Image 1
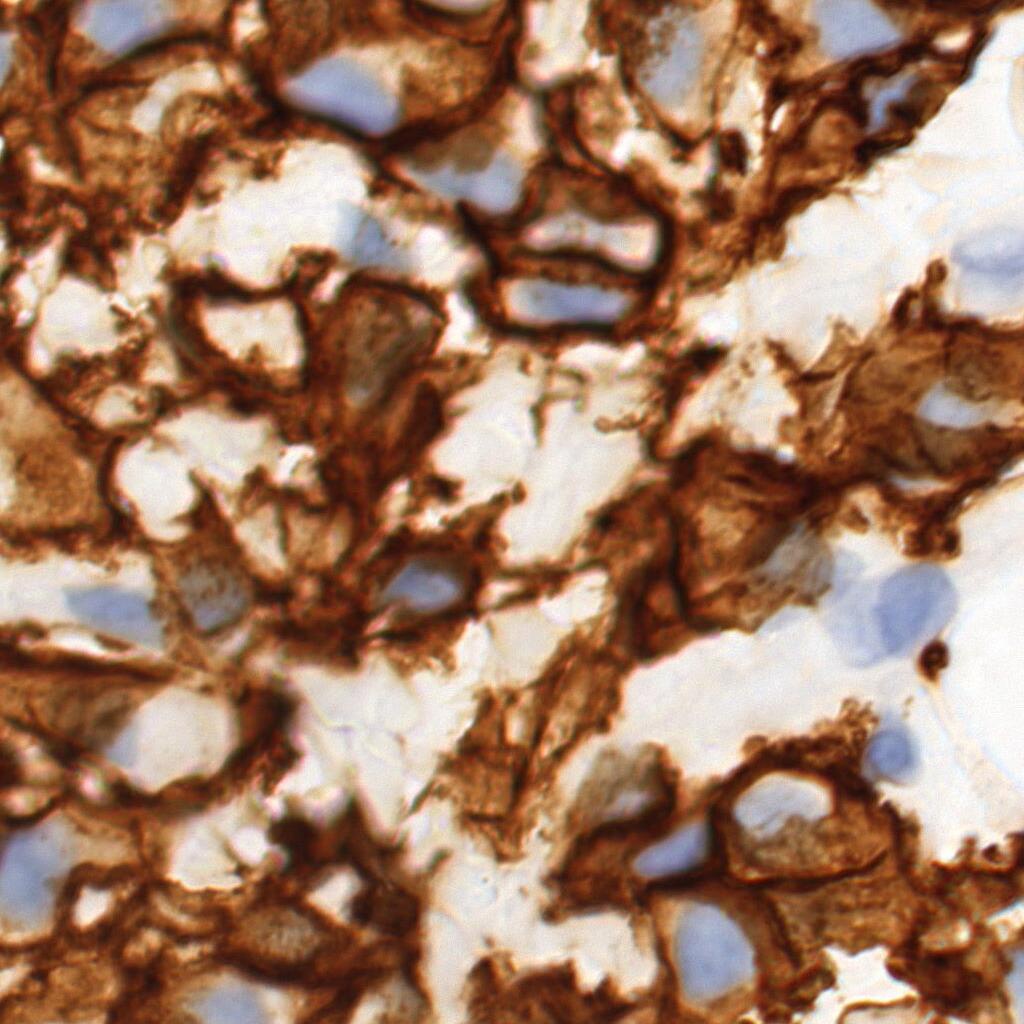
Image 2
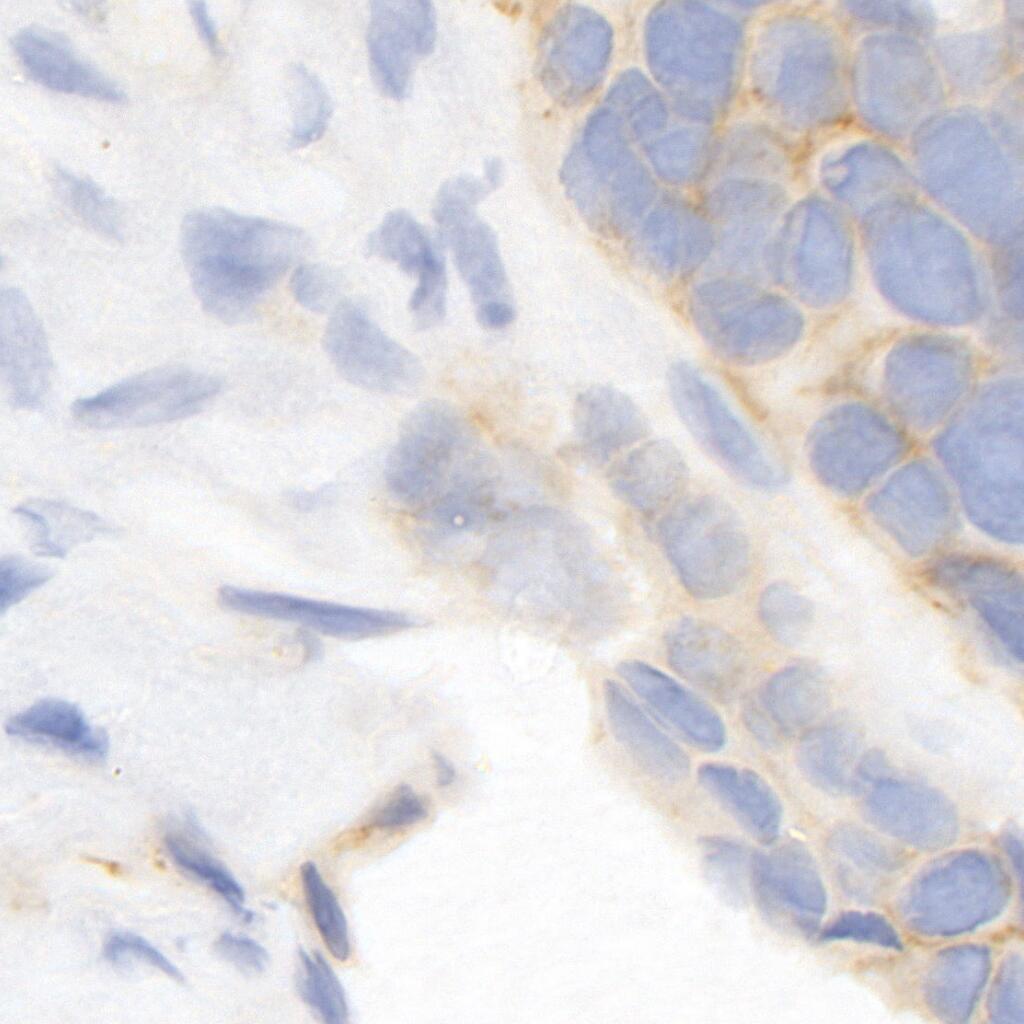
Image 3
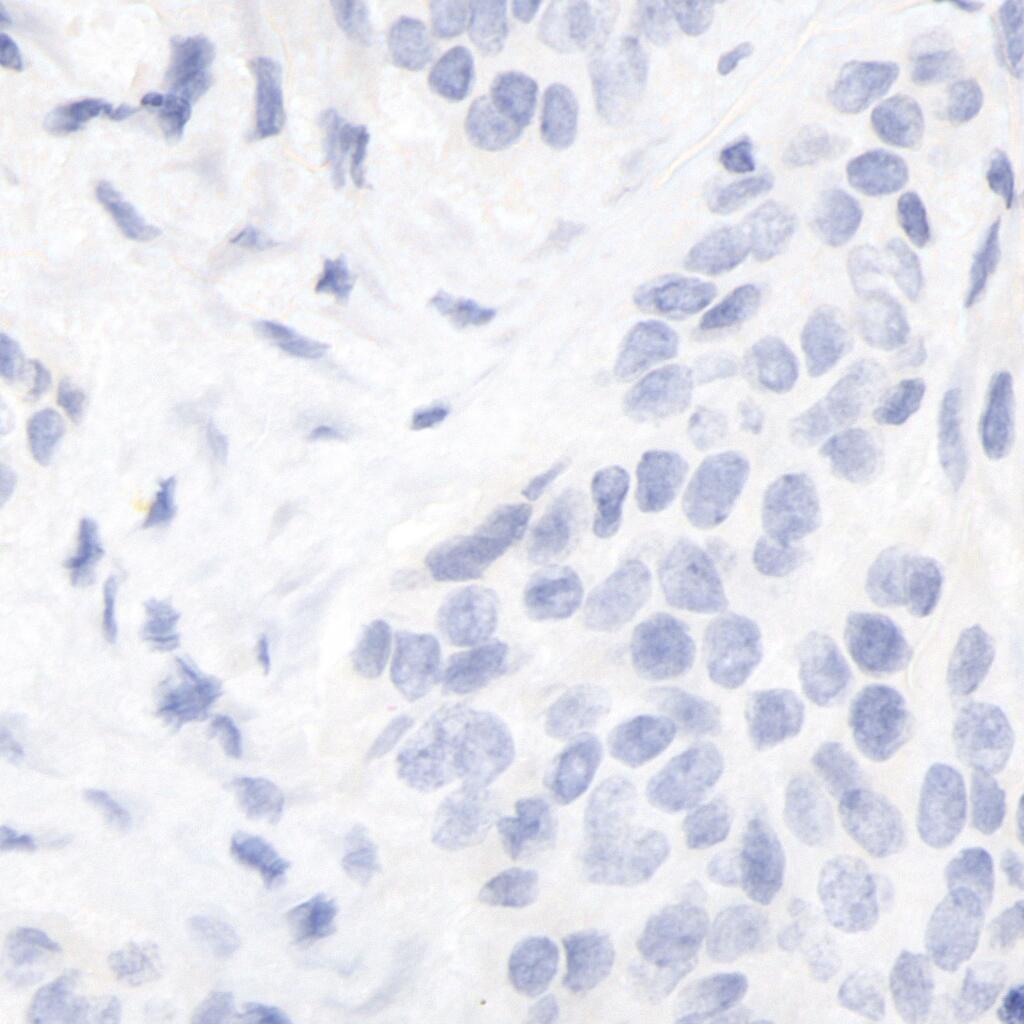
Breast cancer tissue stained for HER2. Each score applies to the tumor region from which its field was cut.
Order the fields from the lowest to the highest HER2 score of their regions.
Image 3 (0), Image 2 (1+), Image 1 (3+).
Image 1: positive.
Image 2: negative.
Image 3: negative.